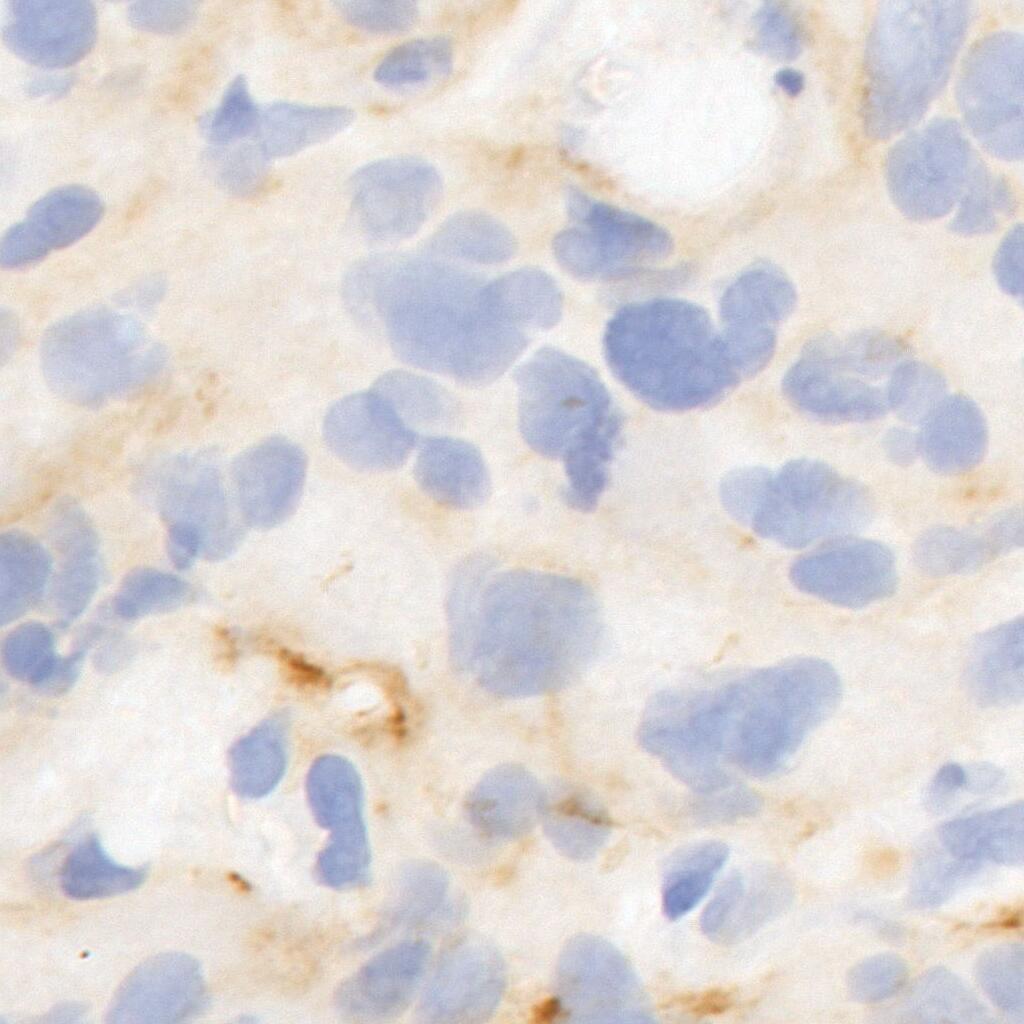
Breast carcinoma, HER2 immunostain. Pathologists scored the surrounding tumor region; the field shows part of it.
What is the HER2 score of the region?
The region scores 1+, a score defined as faint or weak, incomplete membrane staining. The result is negative.